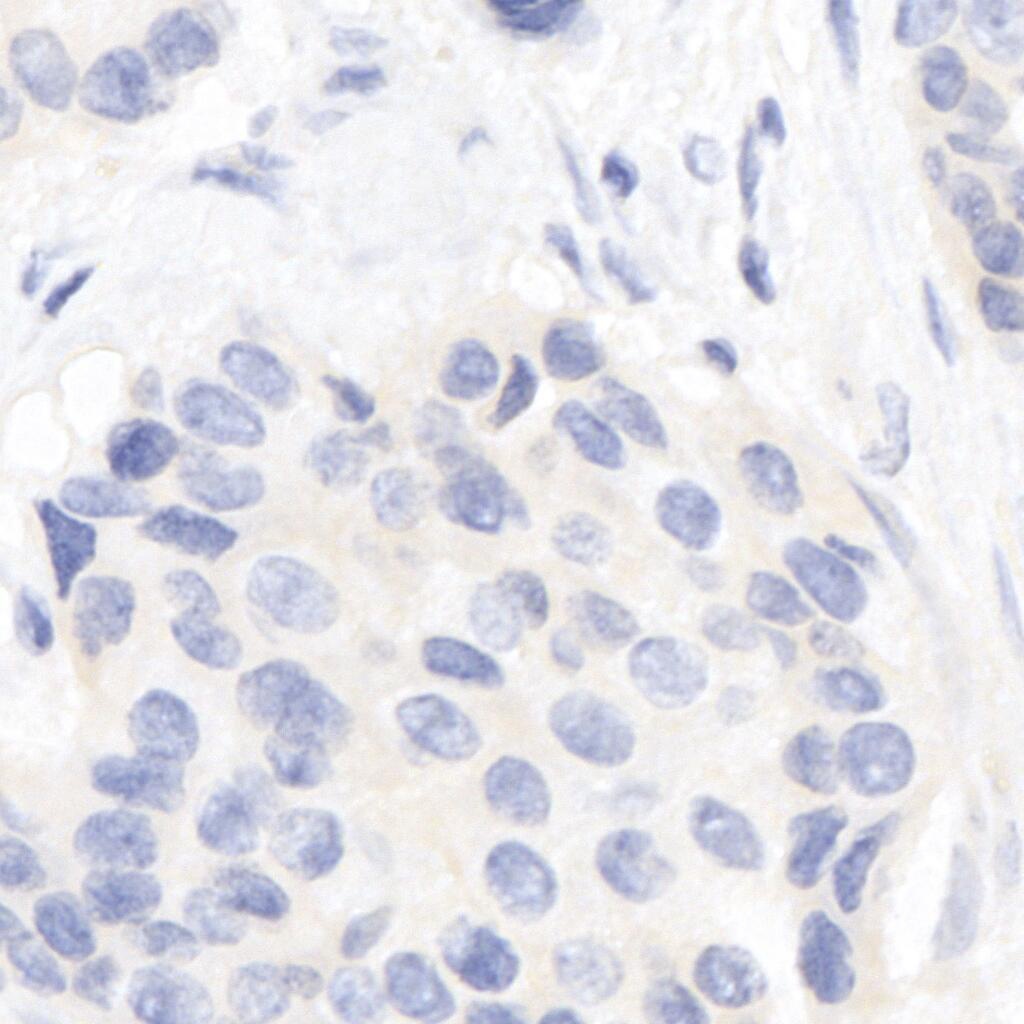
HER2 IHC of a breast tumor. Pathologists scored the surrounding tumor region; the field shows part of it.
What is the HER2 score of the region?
The region scores 0, which is negative.